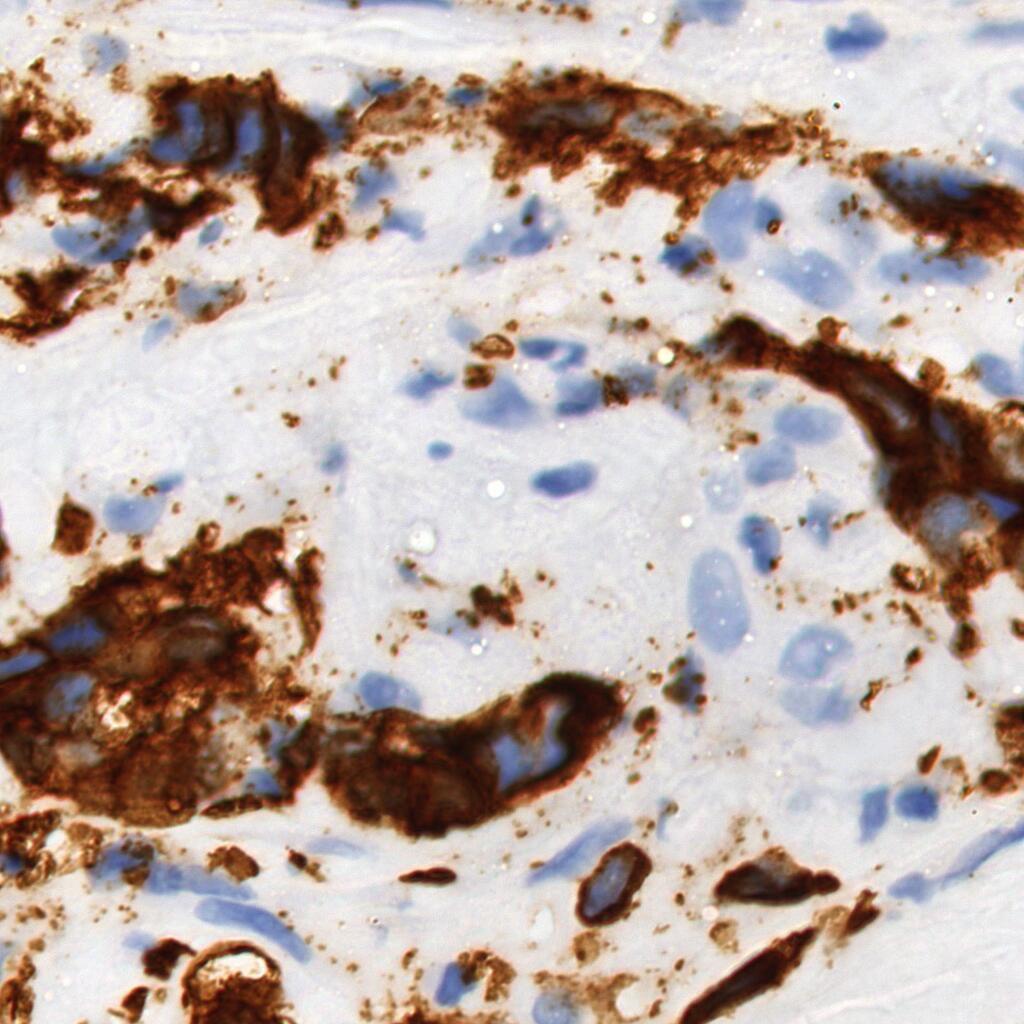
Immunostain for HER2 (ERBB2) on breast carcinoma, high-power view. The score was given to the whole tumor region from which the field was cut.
Region's HER2 IHC score: 3+
Interpretation: positive